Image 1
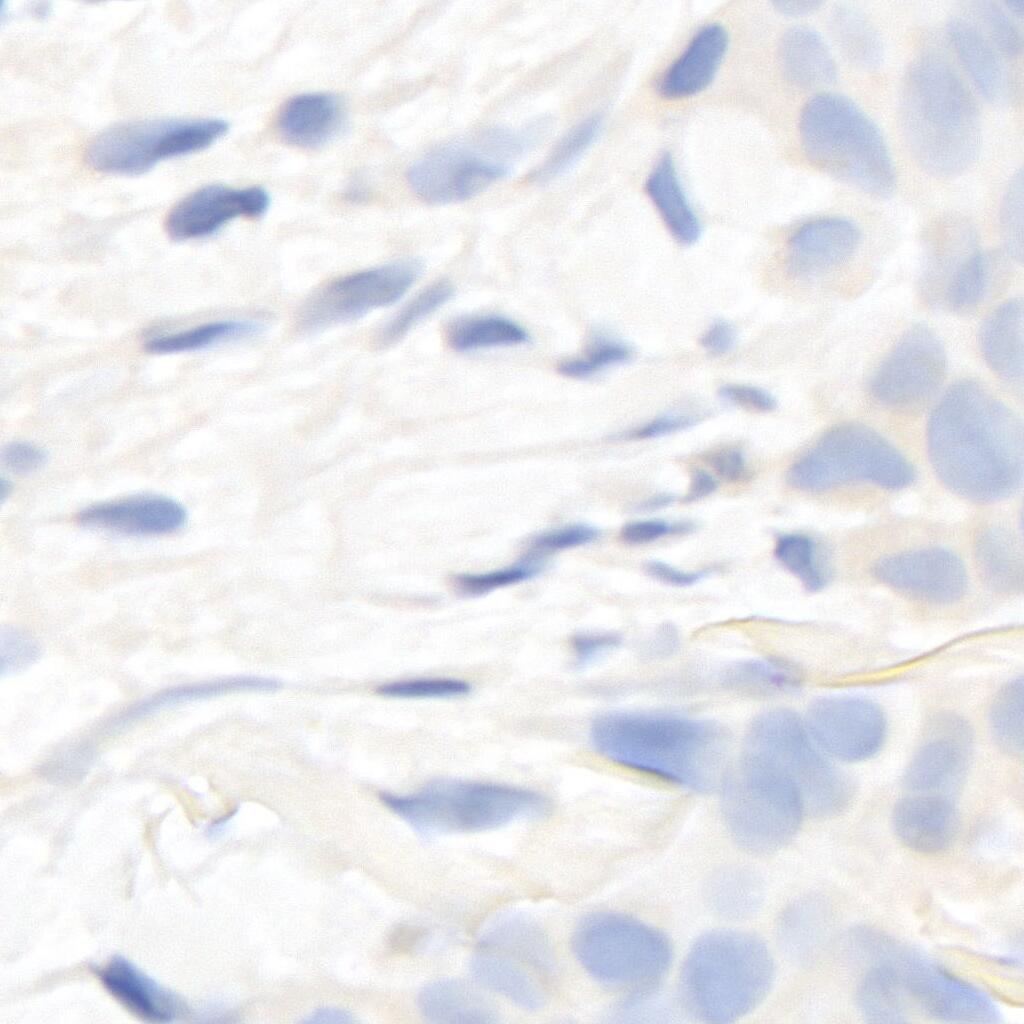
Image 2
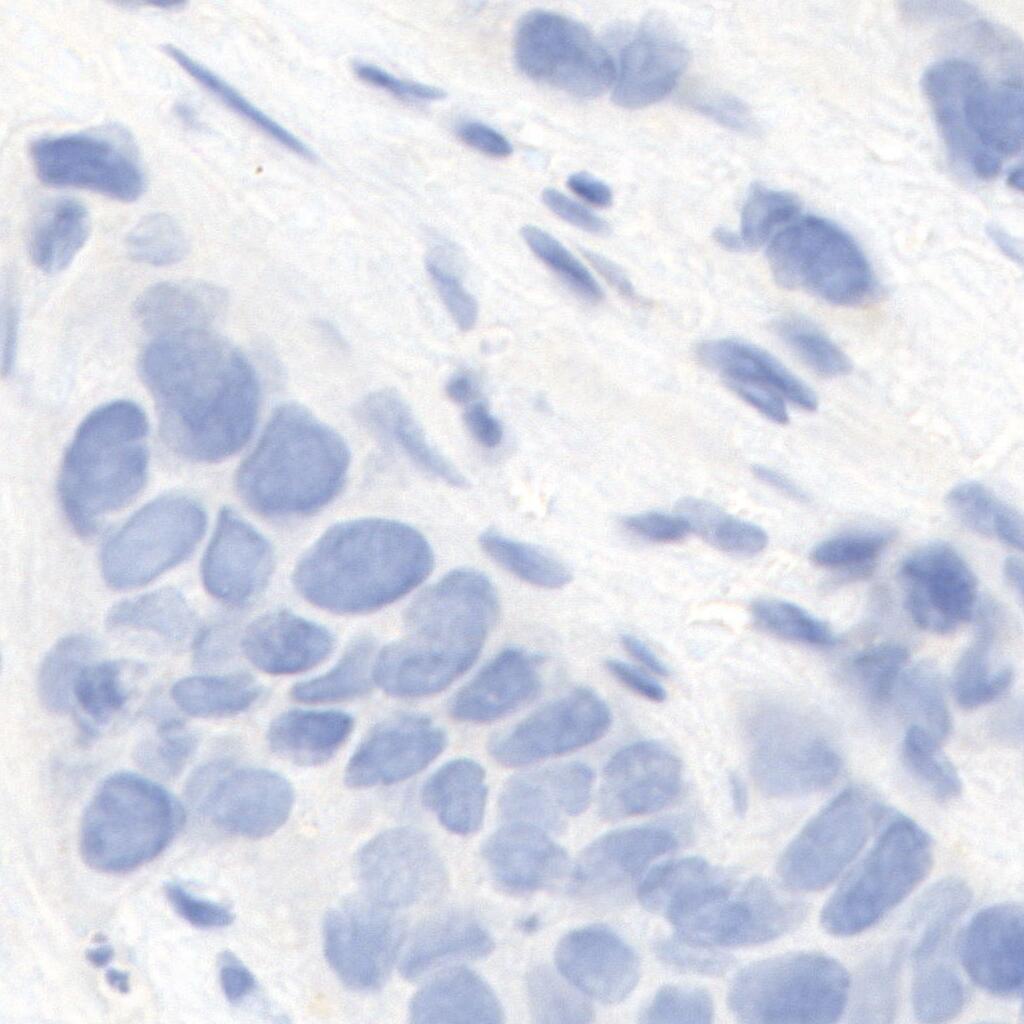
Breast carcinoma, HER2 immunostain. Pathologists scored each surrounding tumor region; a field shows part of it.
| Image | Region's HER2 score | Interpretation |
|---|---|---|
| 1 | 0 | negative |
| 2 | 0 | negative |